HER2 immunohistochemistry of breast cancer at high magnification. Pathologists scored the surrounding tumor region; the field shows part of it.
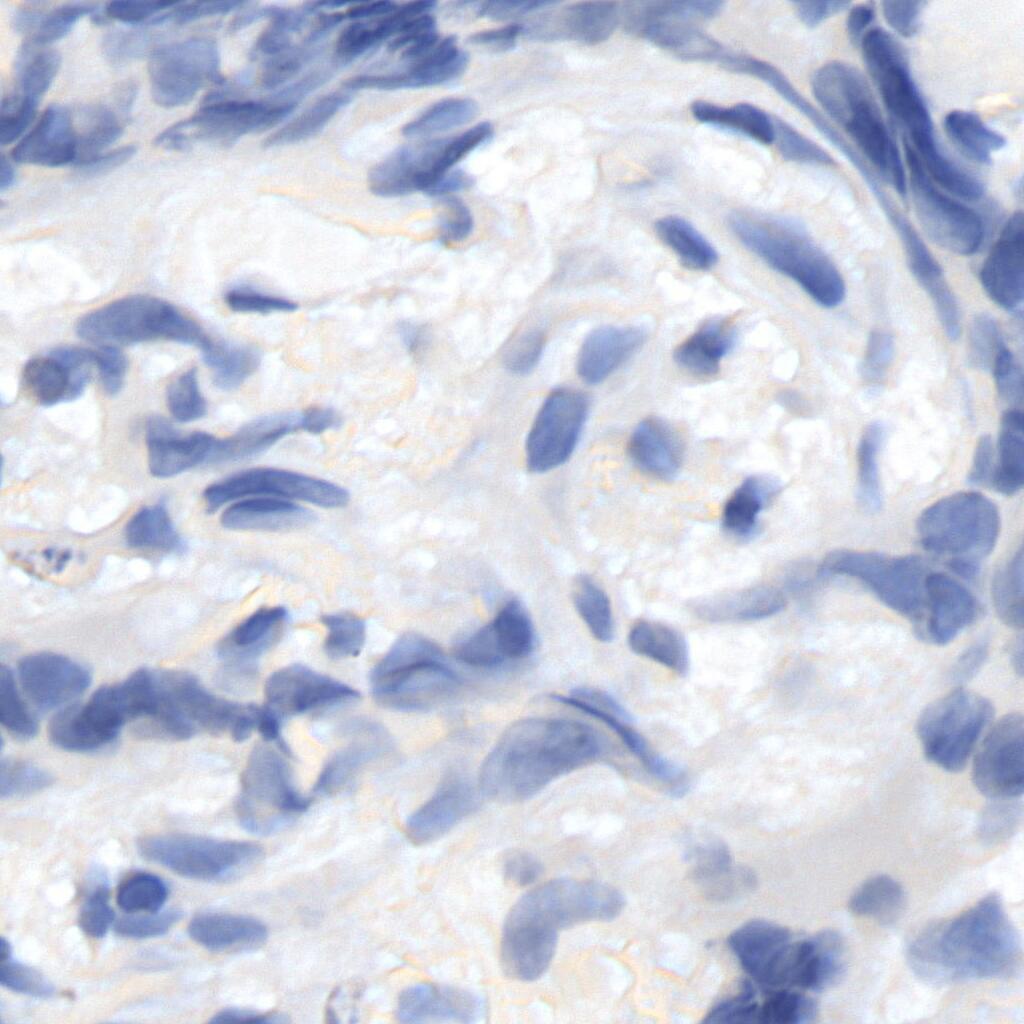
HER2 score of the region: 0
Interpretation: negative